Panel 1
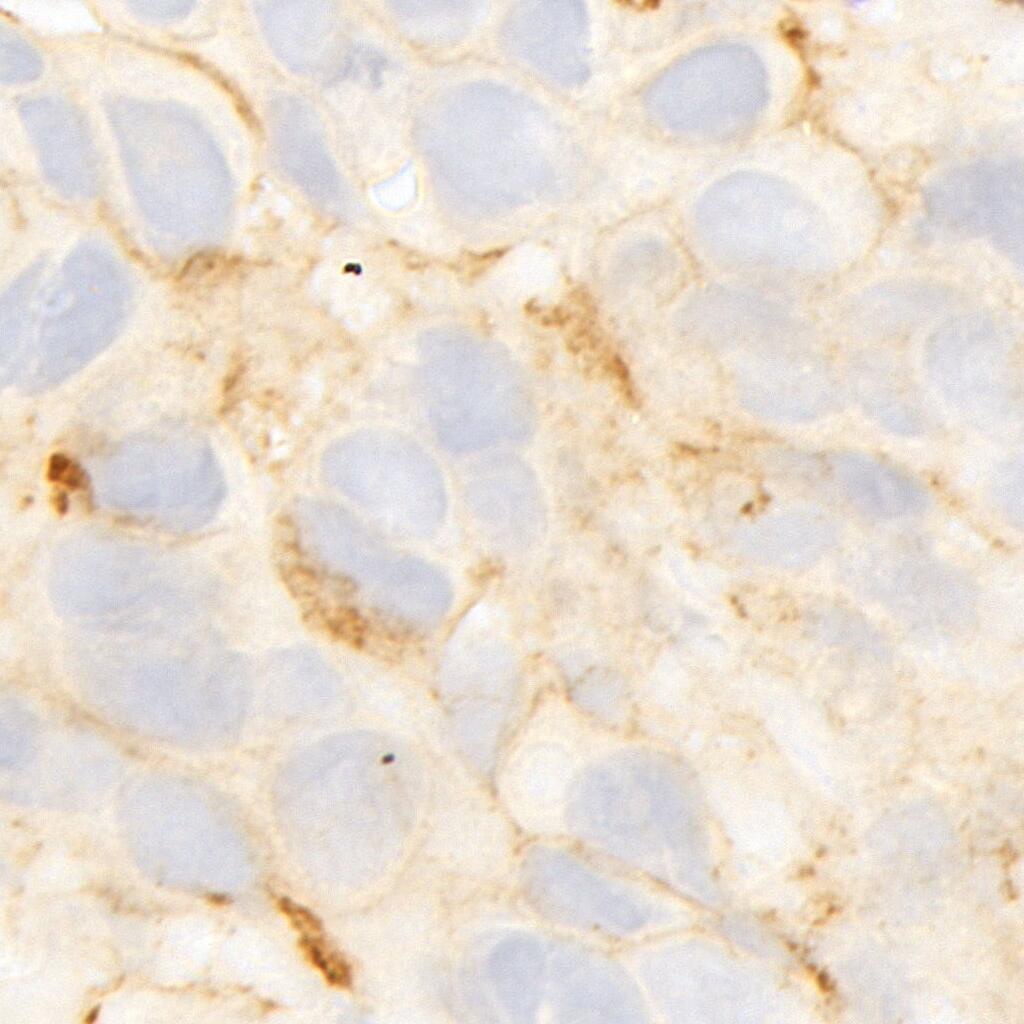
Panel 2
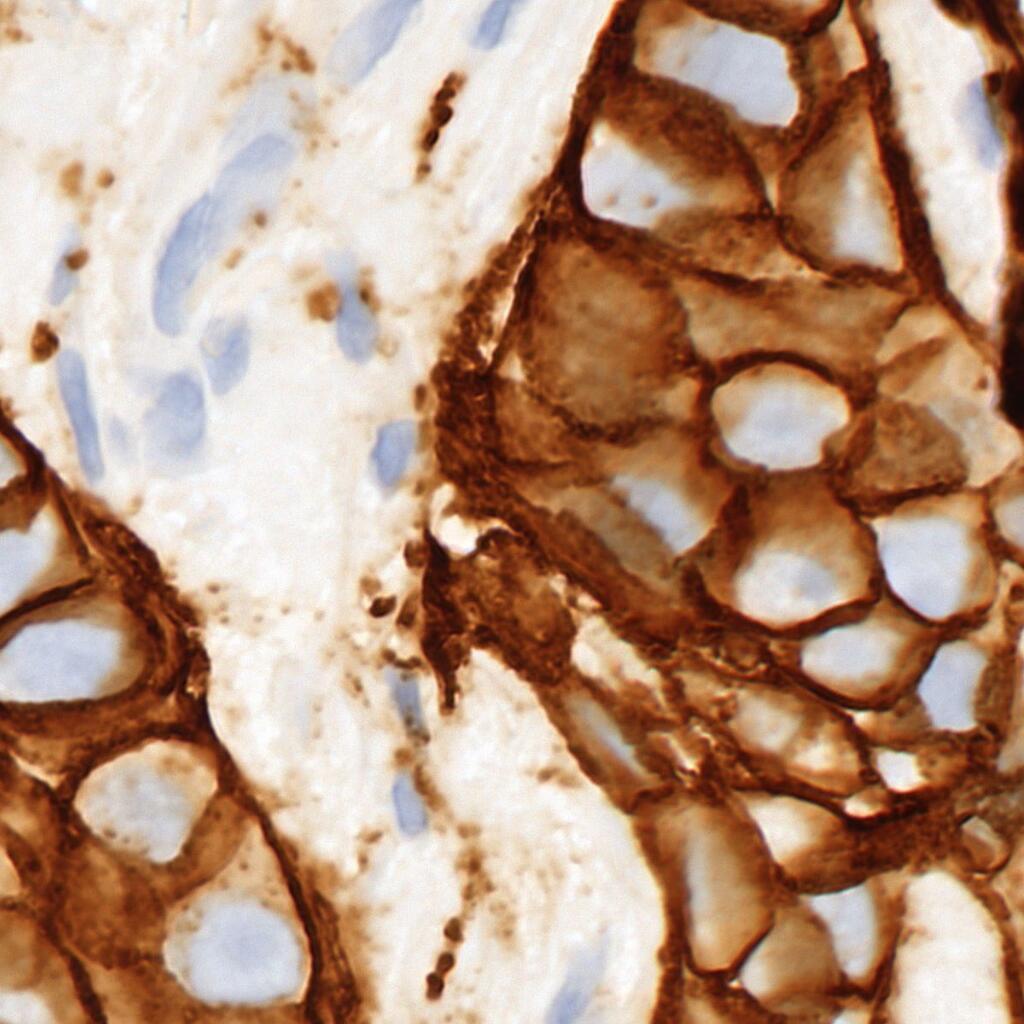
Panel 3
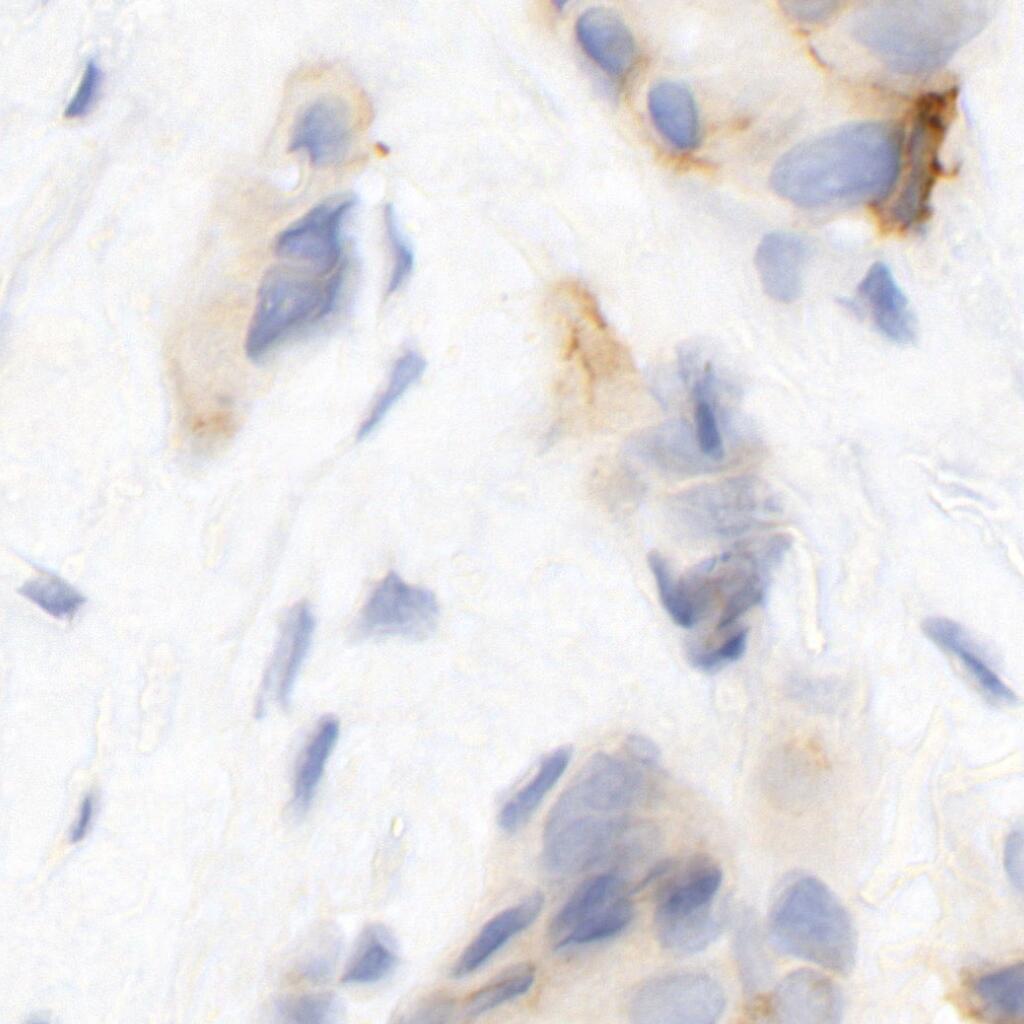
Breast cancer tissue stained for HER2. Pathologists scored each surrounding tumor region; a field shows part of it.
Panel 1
HER2 score of the region: 1+
Interpretation: negative
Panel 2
IHC score of the tumor region: 3+
Interpretation: positive
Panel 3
Region's HER2 IHC score: 1+
Interpretation: negative